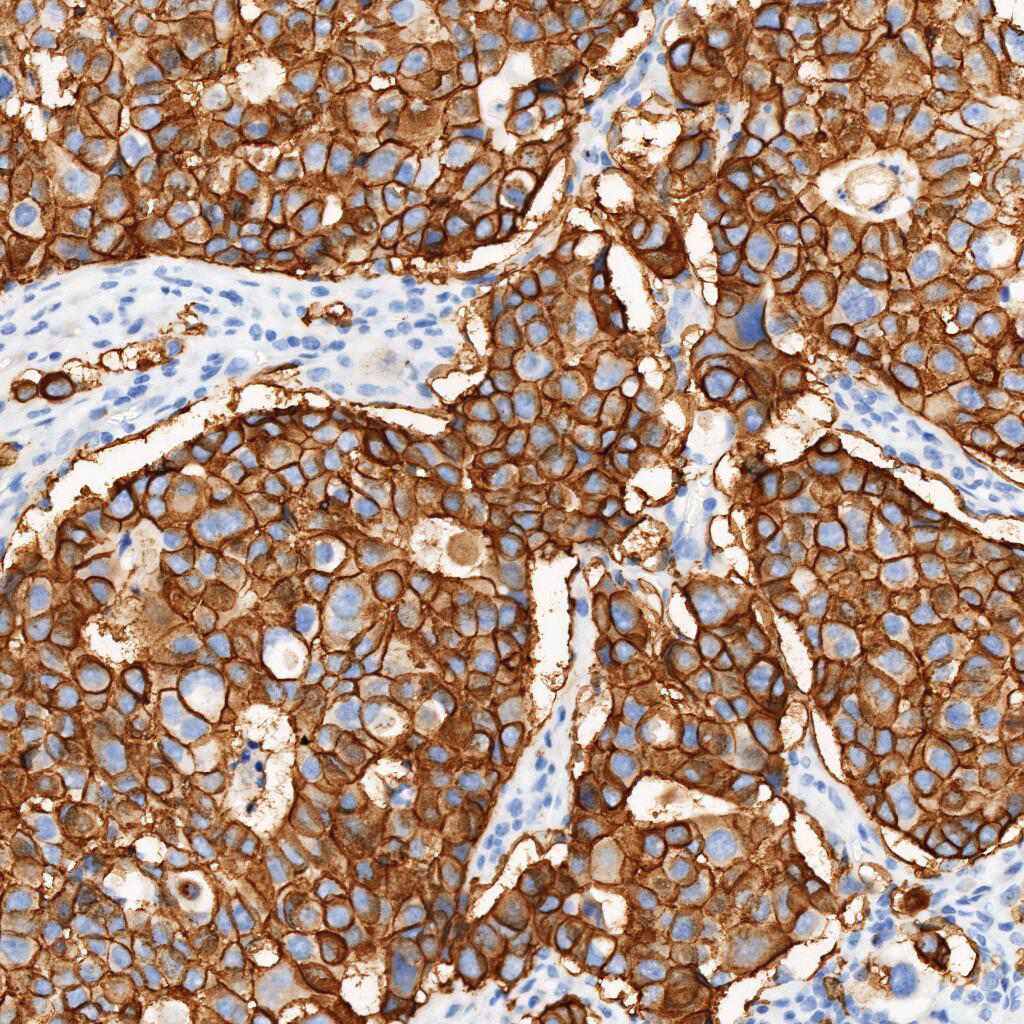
Breast carcinoma, HER2 immunostain.
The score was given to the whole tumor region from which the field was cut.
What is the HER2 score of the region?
The region scores 3+, a score defined as strong, complete circumferential membrane staining in more than 10% of tumor cells. The result is positive.